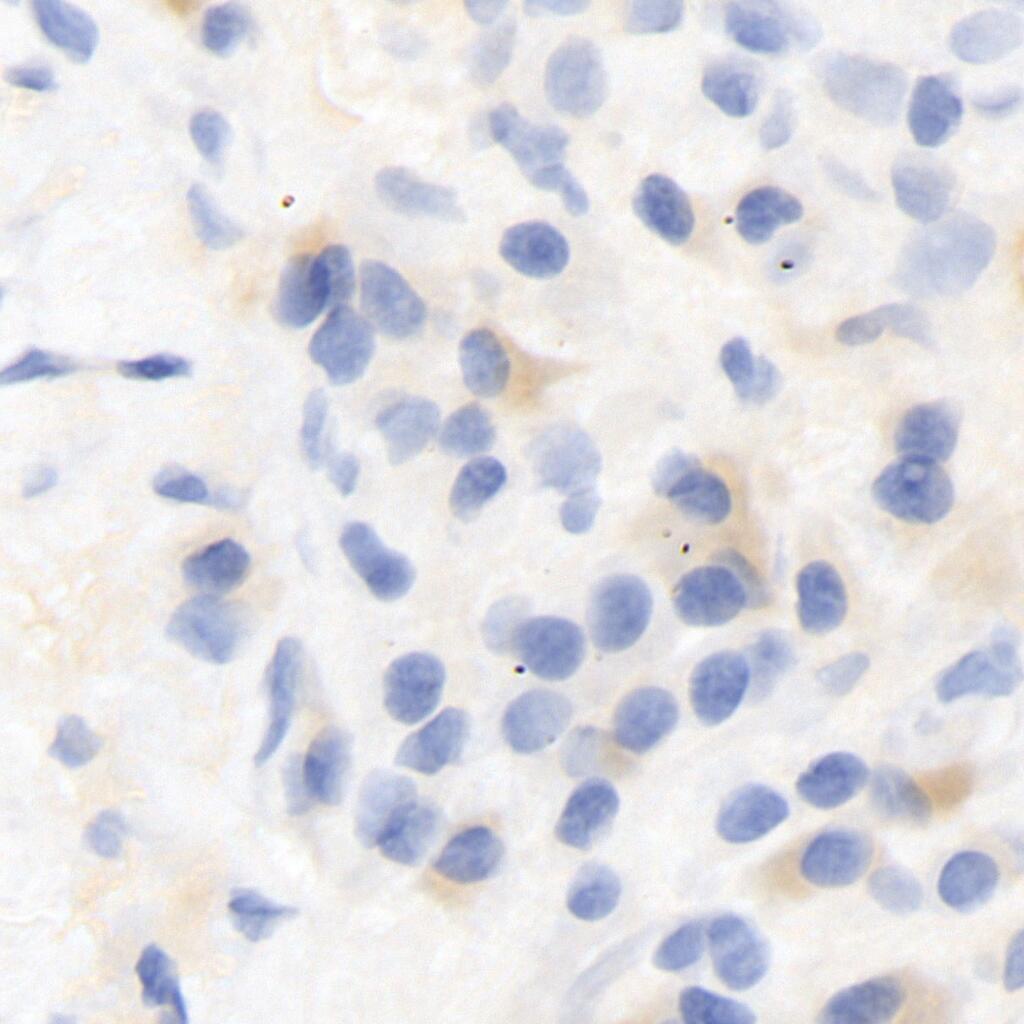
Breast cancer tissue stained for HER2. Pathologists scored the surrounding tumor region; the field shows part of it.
Region's HER2 IHC score: 0
Interpretation: negative